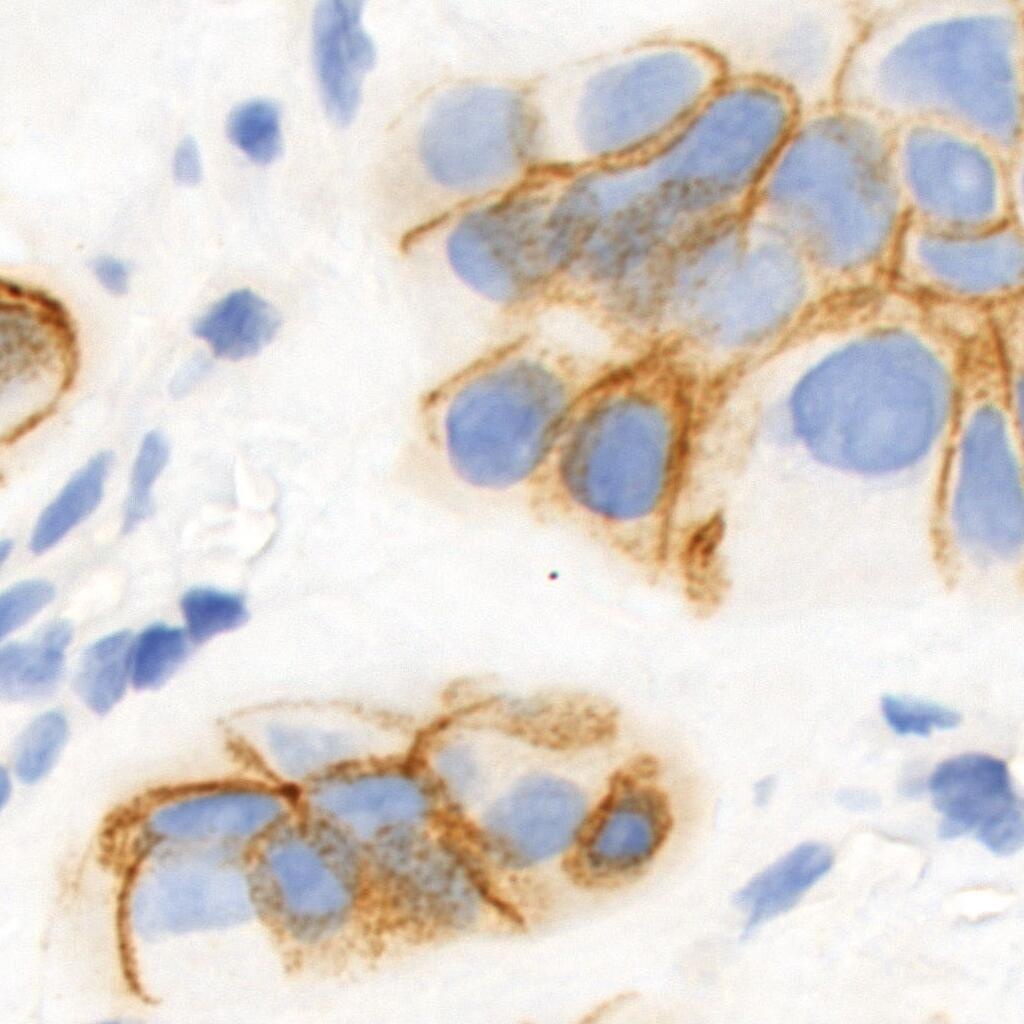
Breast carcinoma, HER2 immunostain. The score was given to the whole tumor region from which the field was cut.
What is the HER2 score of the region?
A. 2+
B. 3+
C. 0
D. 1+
A. 2+